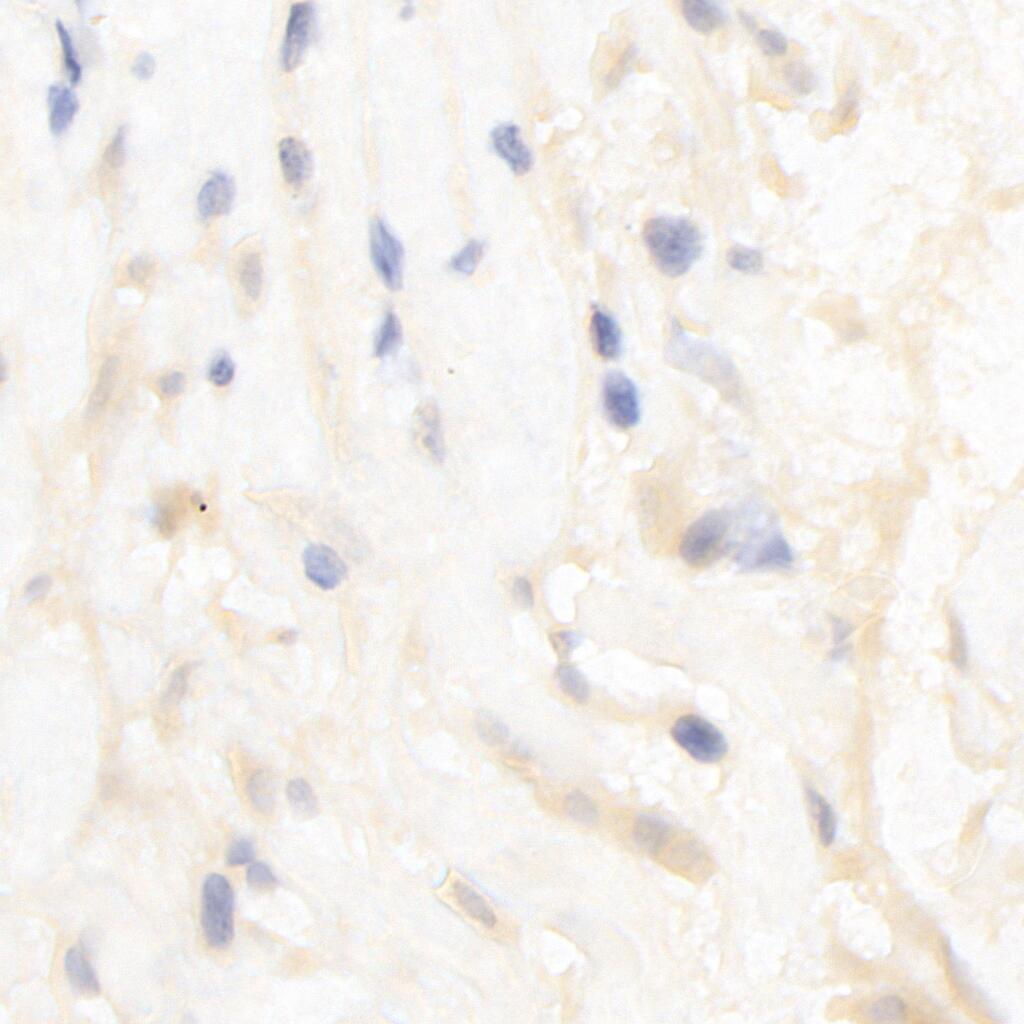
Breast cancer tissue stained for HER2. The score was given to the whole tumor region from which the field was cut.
HER2 score of the region: 0 (negative).